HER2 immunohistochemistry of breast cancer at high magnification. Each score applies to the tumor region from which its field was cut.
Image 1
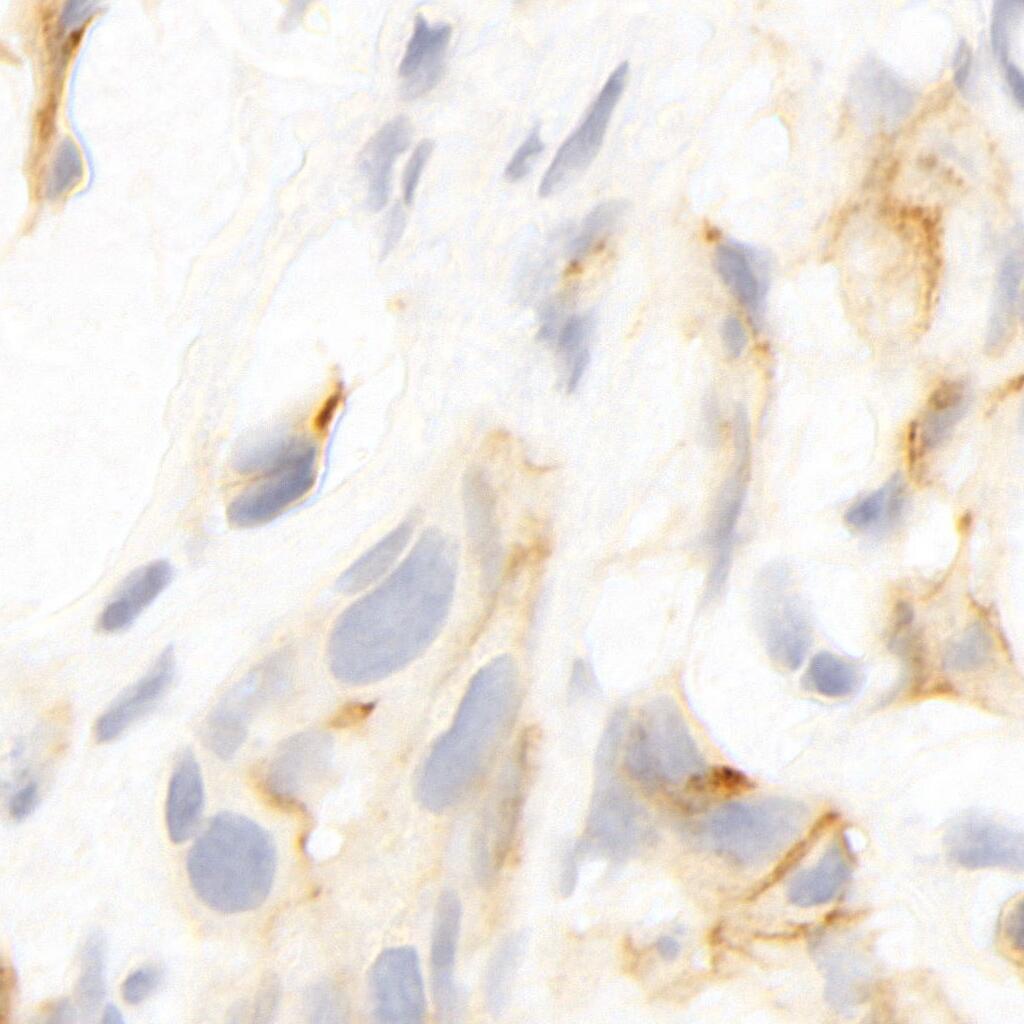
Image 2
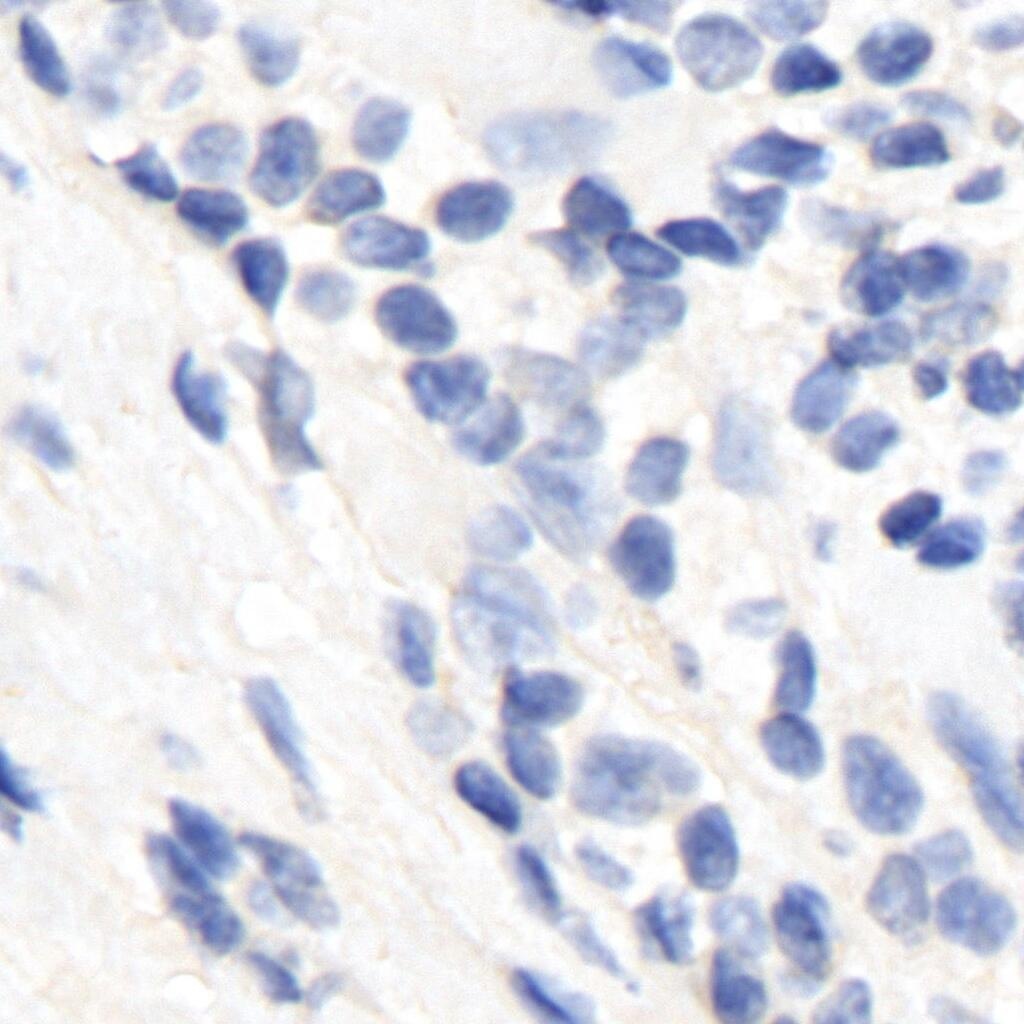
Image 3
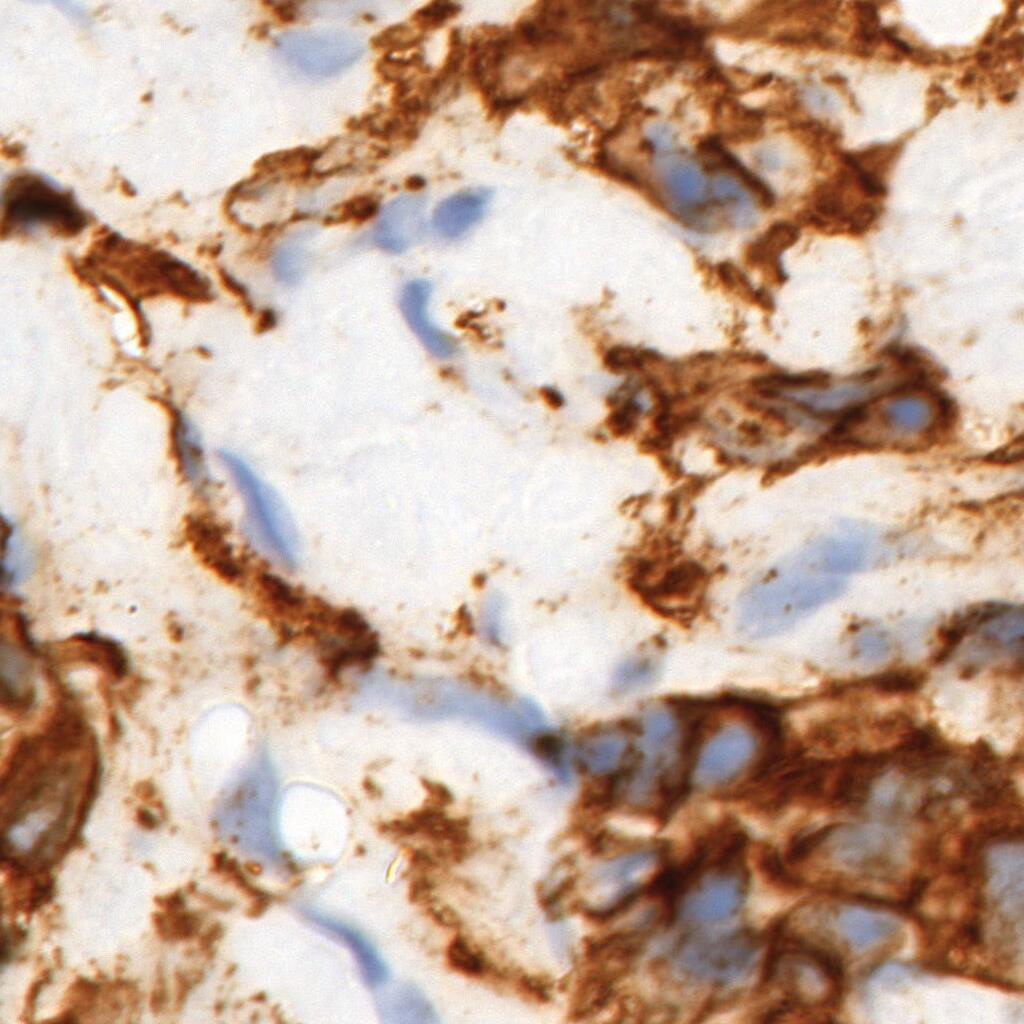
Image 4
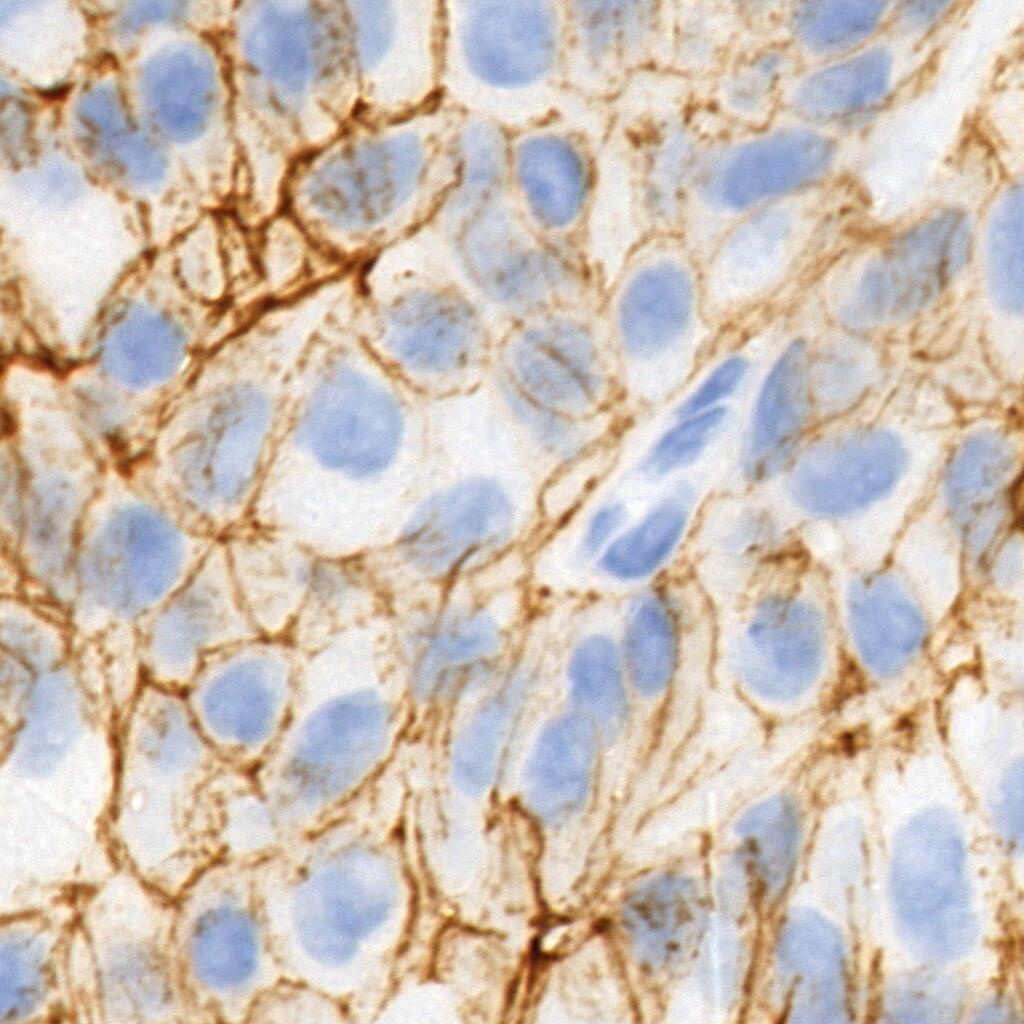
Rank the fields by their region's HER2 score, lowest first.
Image 2 (0), Image 1 (1+), Image 4 (2+), Image 3 (3+).
Image 1: negative.
Image 2: negative.
Image 3: positive.
Image 4: equivocal.